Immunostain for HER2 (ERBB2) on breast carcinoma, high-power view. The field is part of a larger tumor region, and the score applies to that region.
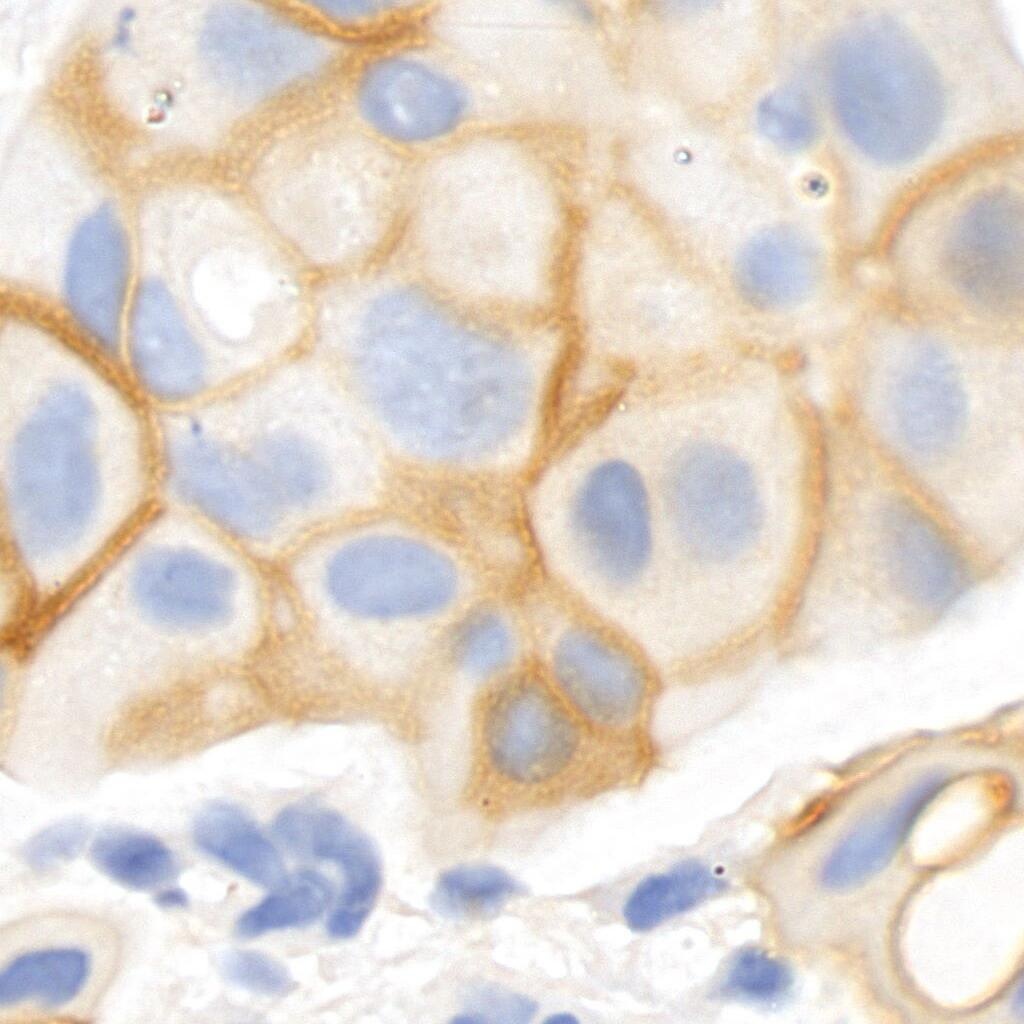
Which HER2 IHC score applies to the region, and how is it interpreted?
Region's HER2 IHC score: 2+, equivocal. This score means weak to moderate circumferential membrane staining in over 10% of tumor cells.